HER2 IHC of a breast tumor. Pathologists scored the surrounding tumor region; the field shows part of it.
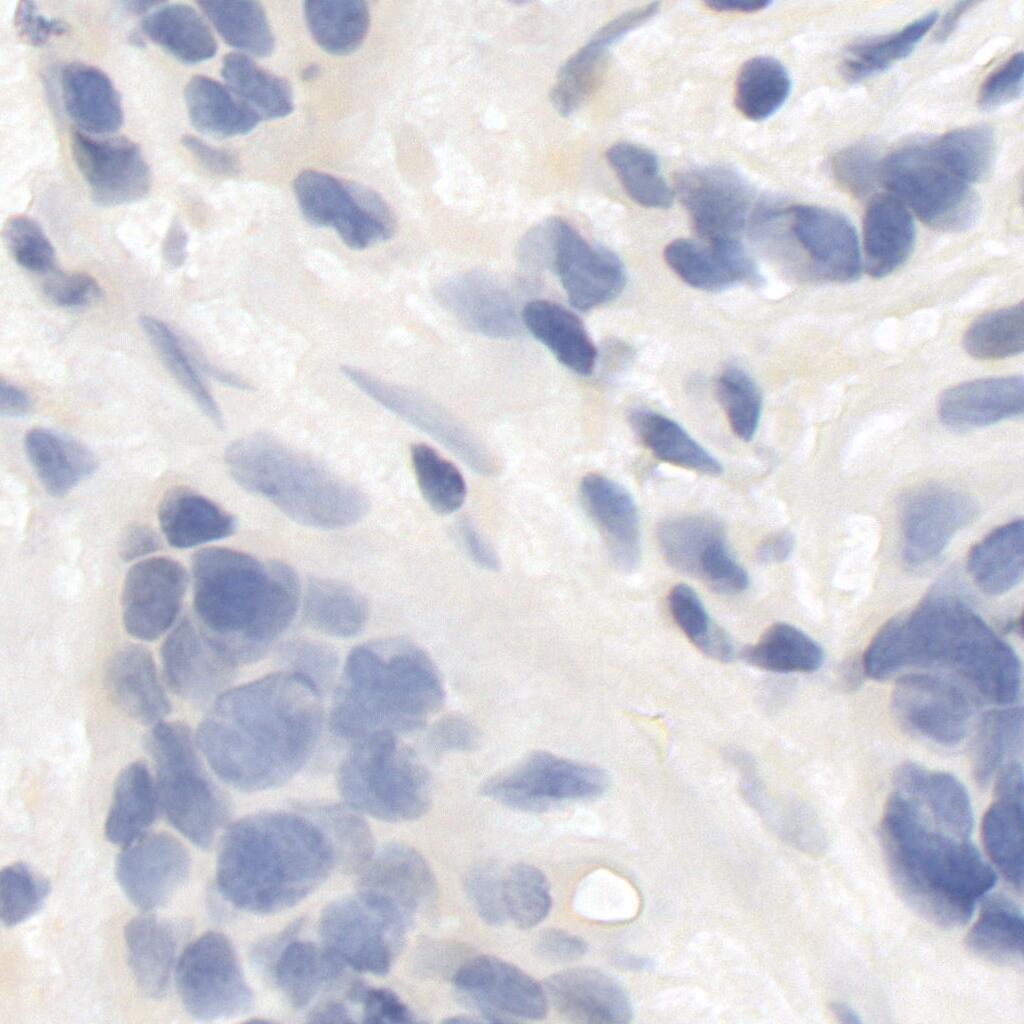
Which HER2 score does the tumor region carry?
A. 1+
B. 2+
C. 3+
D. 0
D. 0